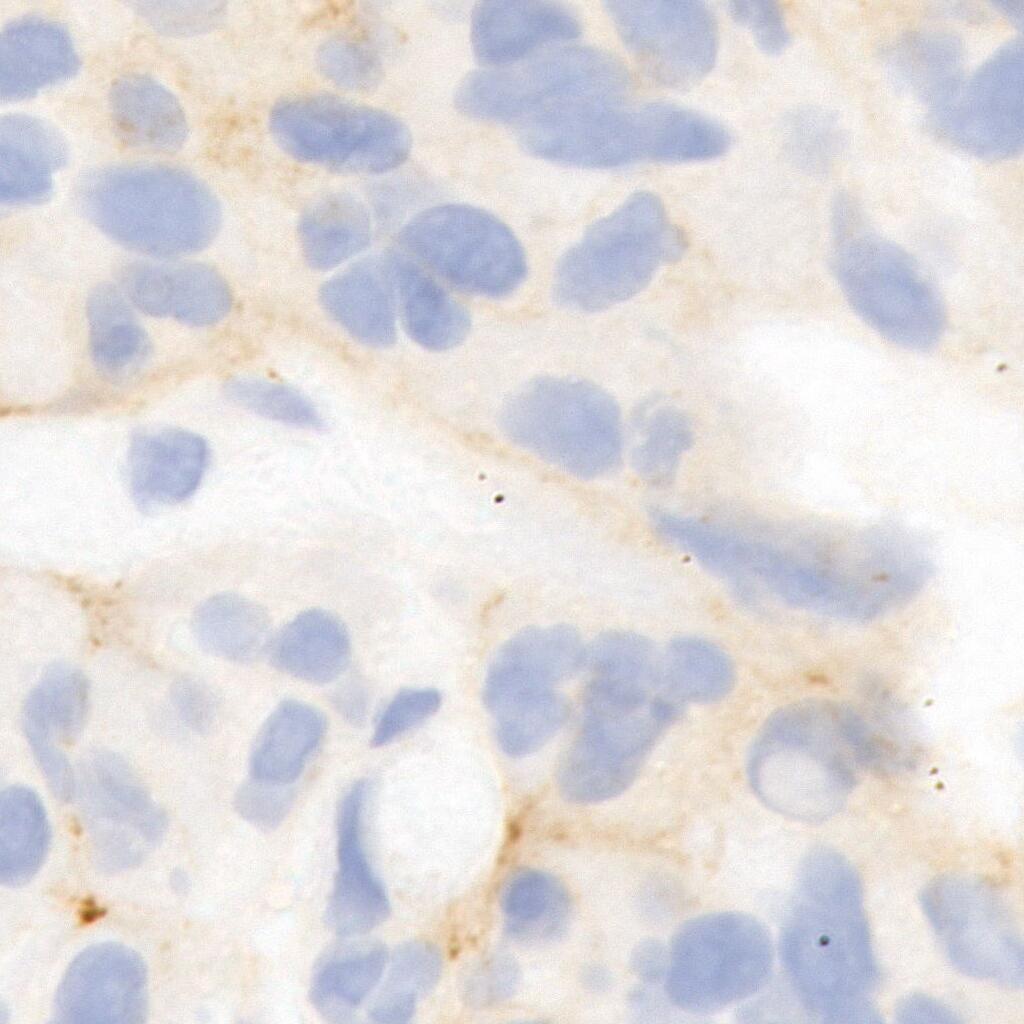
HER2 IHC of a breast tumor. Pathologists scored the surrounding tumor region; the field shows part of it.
The region scores 1+, a score defined as faint or weak, incomplete membrane staining. The result is negative.